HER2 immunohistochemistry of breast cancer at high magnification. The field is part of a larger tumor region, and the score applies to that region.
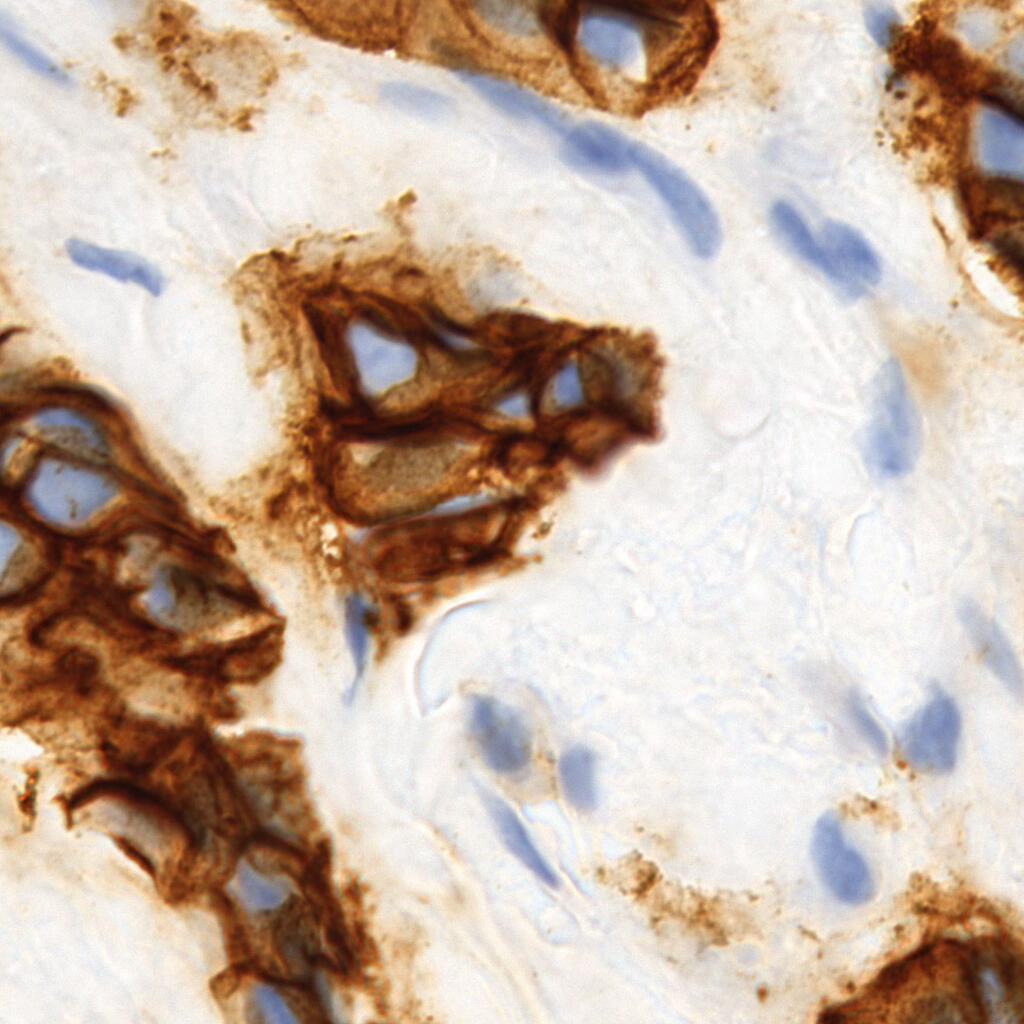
HER2 score of the region: 3+
Interpretation: positive